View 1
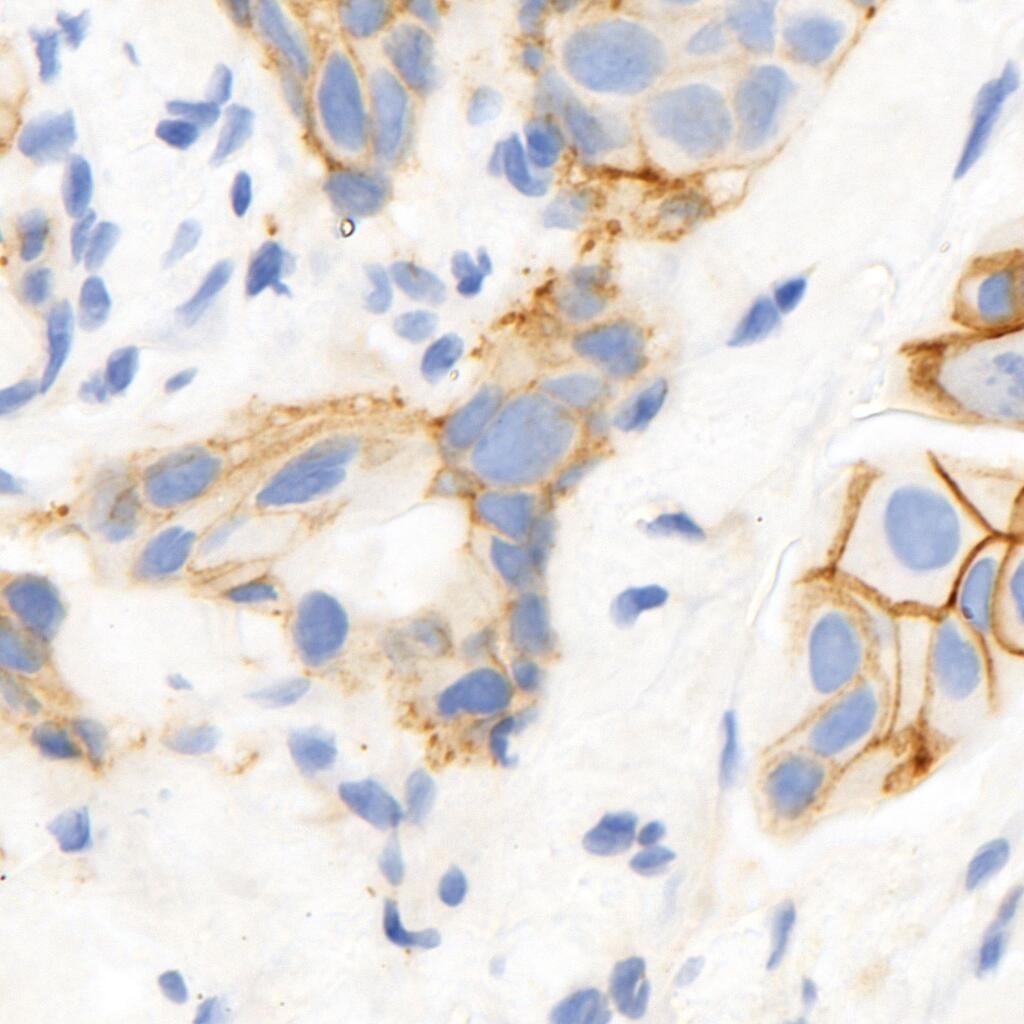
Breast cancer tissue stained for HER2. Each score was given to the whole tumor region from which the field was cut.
IHC score of the tumor region: 2+, equivocal. This score means weak to moderate complete membrane staining in more than 10% of tumor cells.
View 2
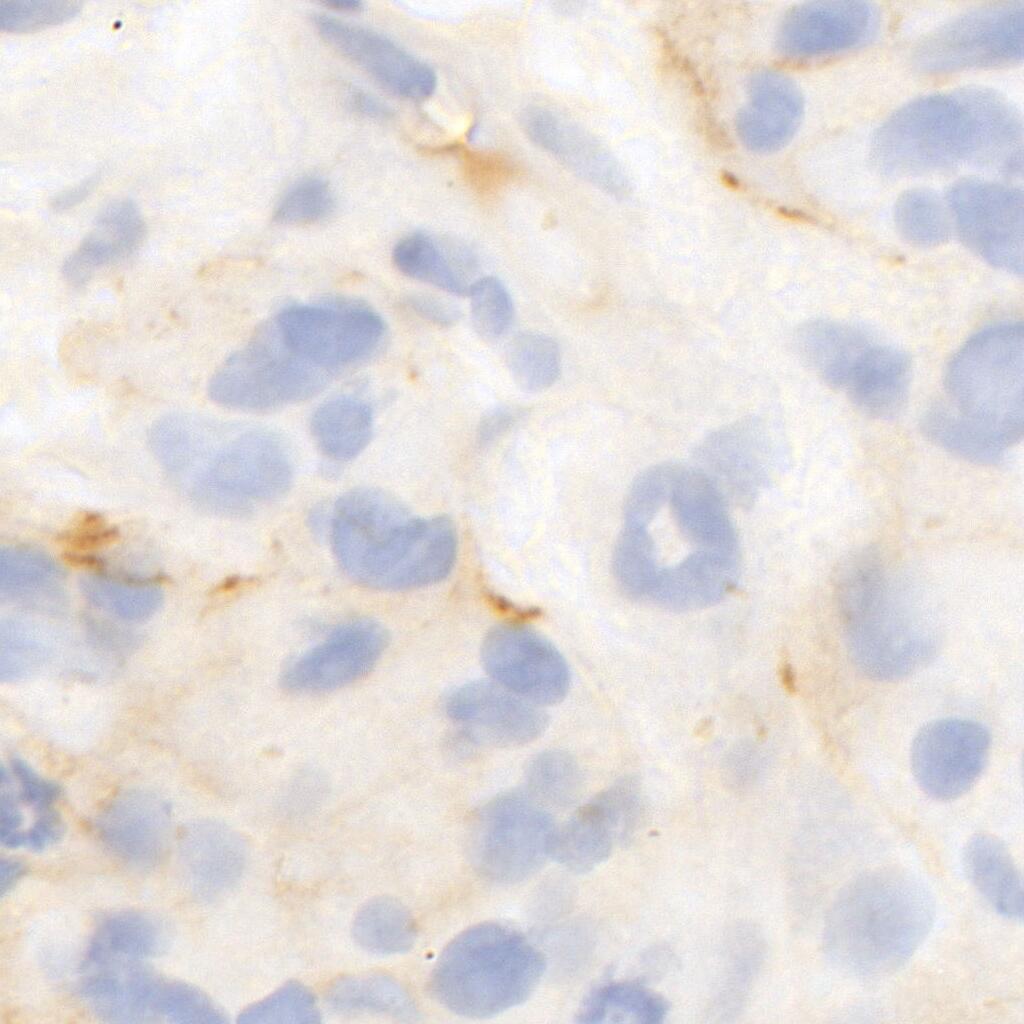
HER2 score of the region: 1+, negative. This score means faint or weak, incomplete membrane staining.
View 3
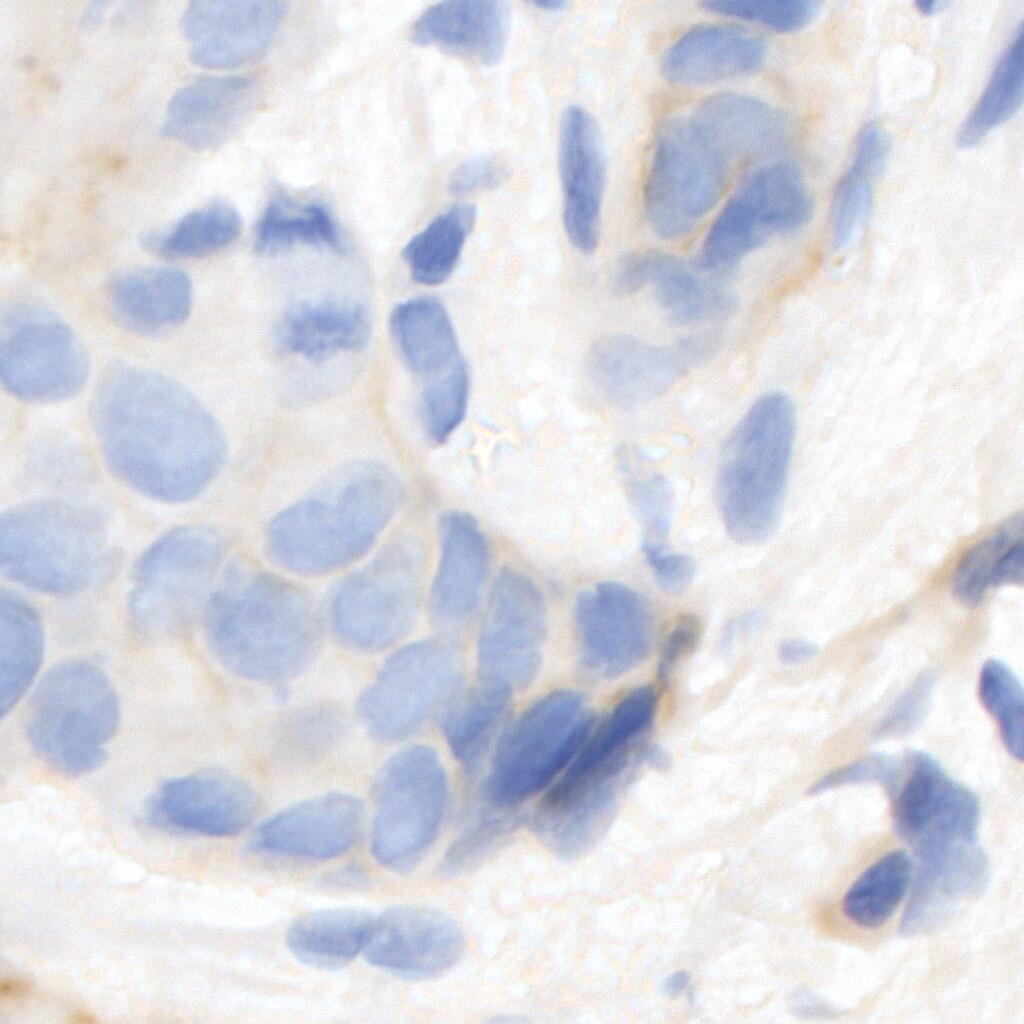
HER2 score of the region: 1+ (negative).
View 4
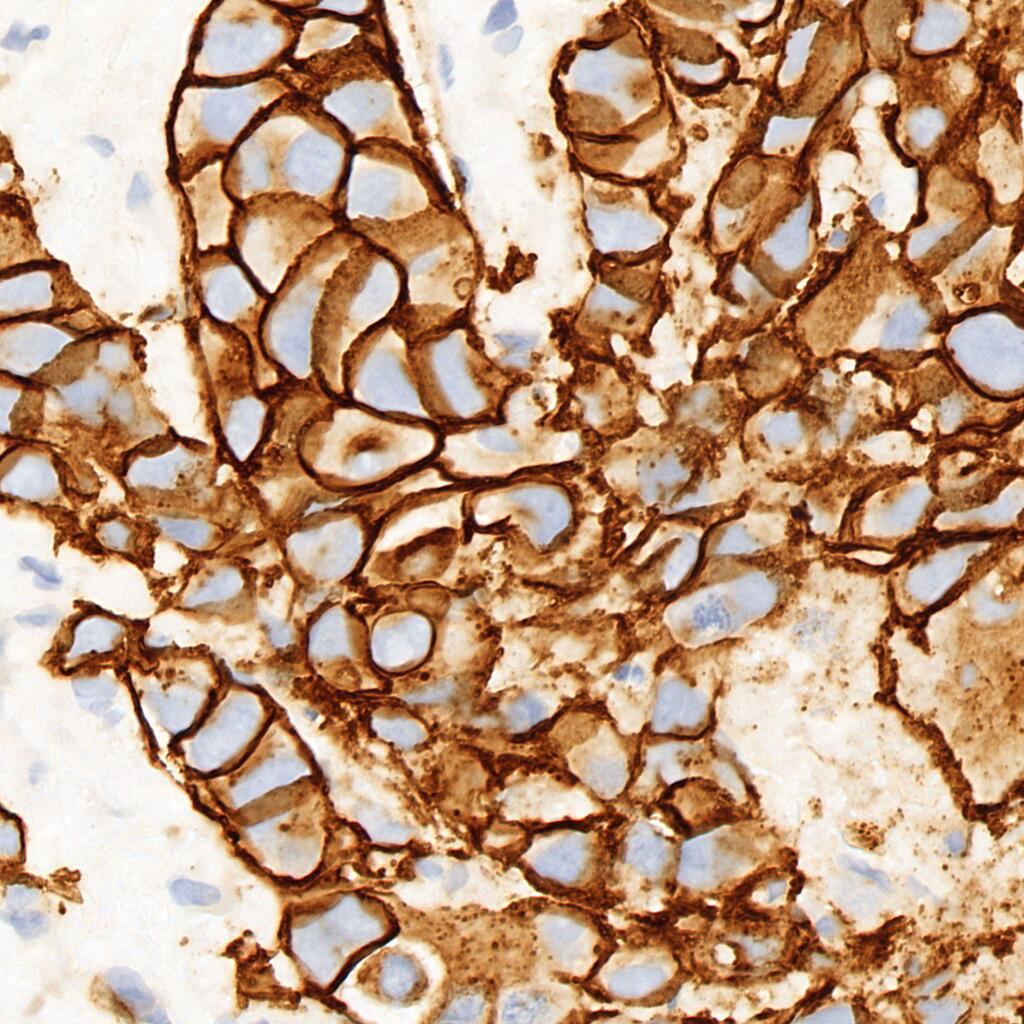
The region is positive for HER2 by immunohistochemistry (score 3+).